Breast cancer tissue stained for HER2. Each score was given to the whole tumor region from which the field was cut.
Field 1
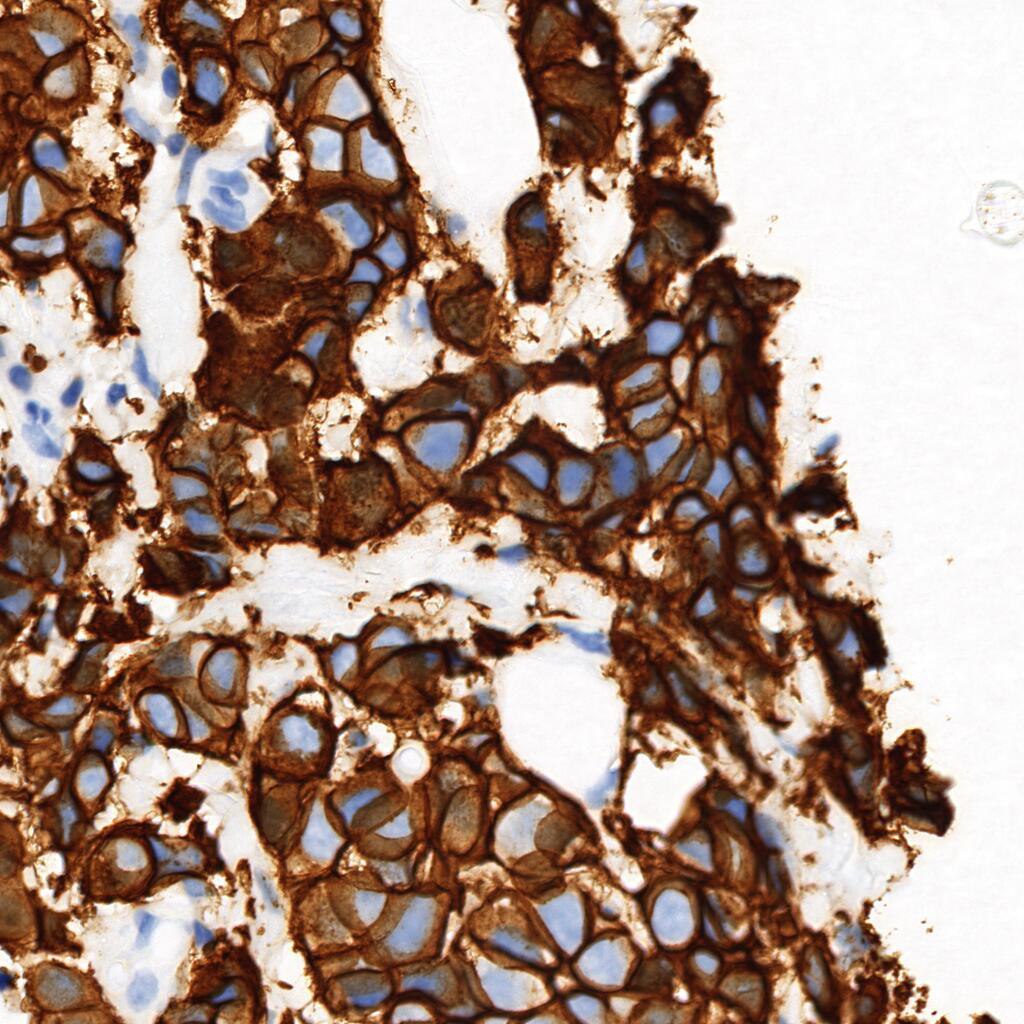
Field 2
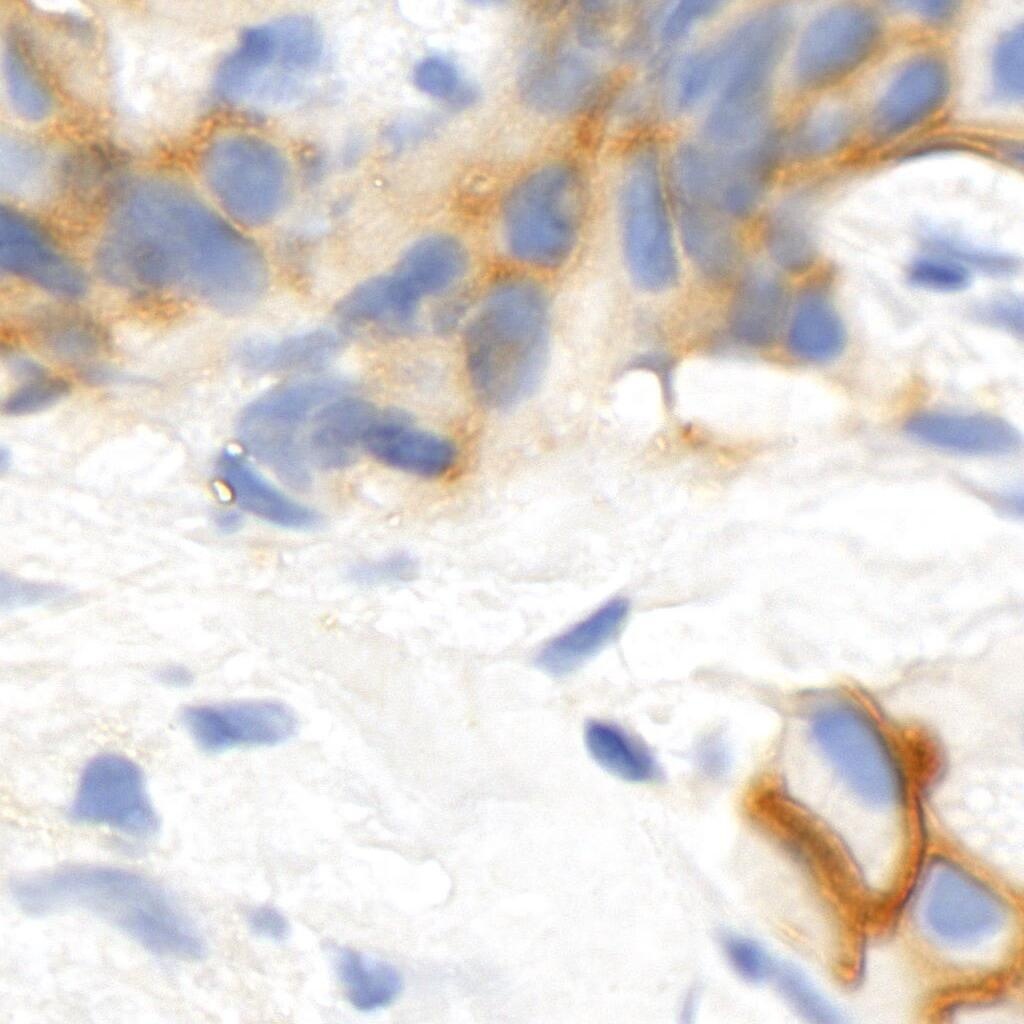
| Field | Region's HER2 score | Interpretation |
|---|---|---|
| 1 | 3+ | positive |
| 2 | 2+ | equivocal |